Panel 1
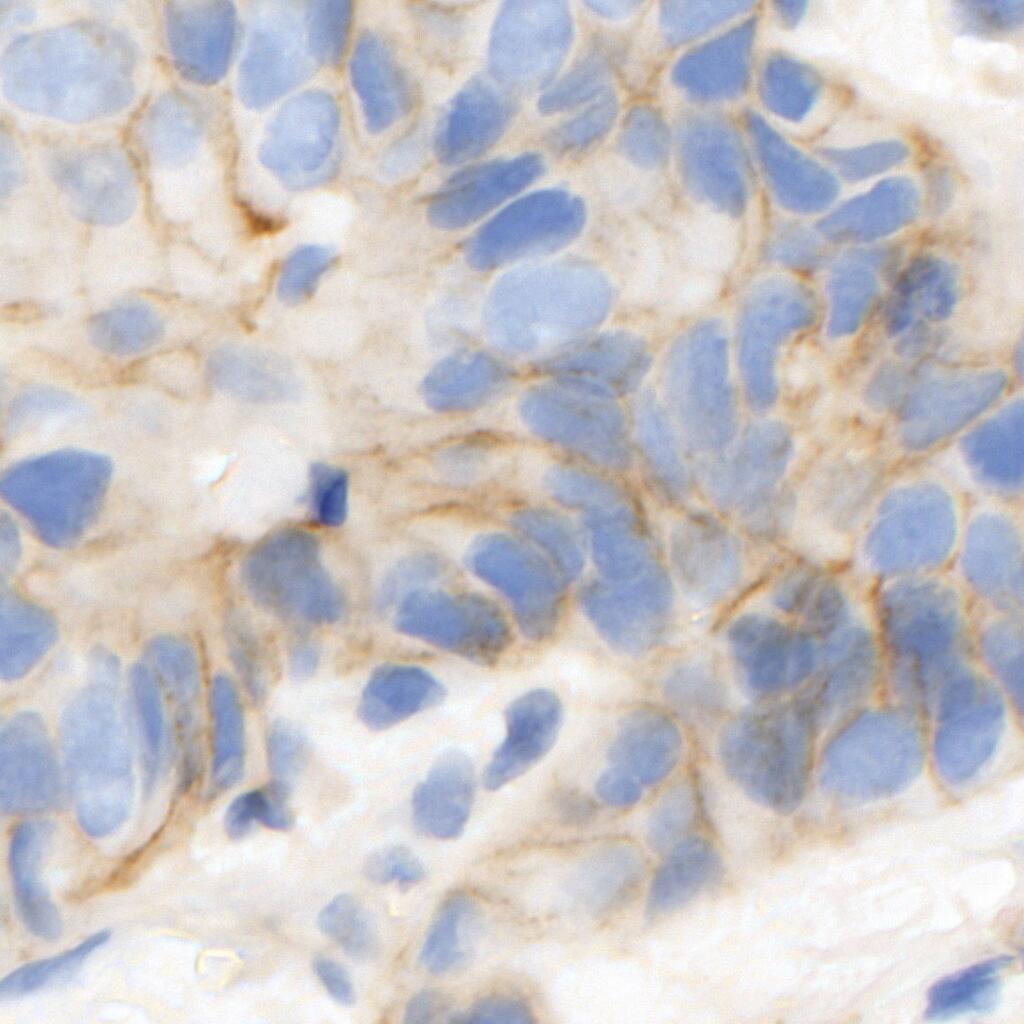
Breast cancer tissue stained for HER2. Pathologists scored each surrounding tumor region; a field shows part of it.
HER2 score of the region: 1+, negative. This score means faint or weak, incomplete membrane staining. One field does not decide a patient's score, which is read over all tumor cells in the specimen.
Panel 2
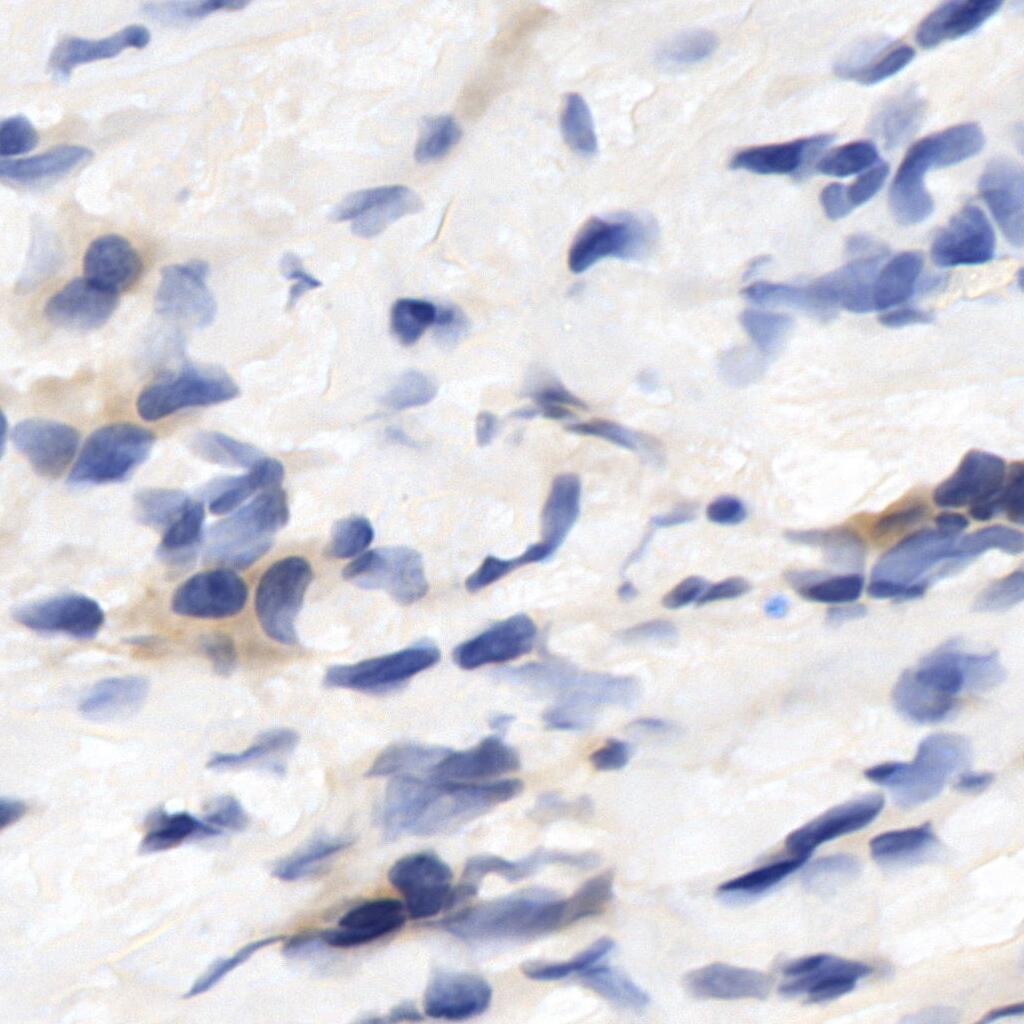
The region scores 0, which is negative.
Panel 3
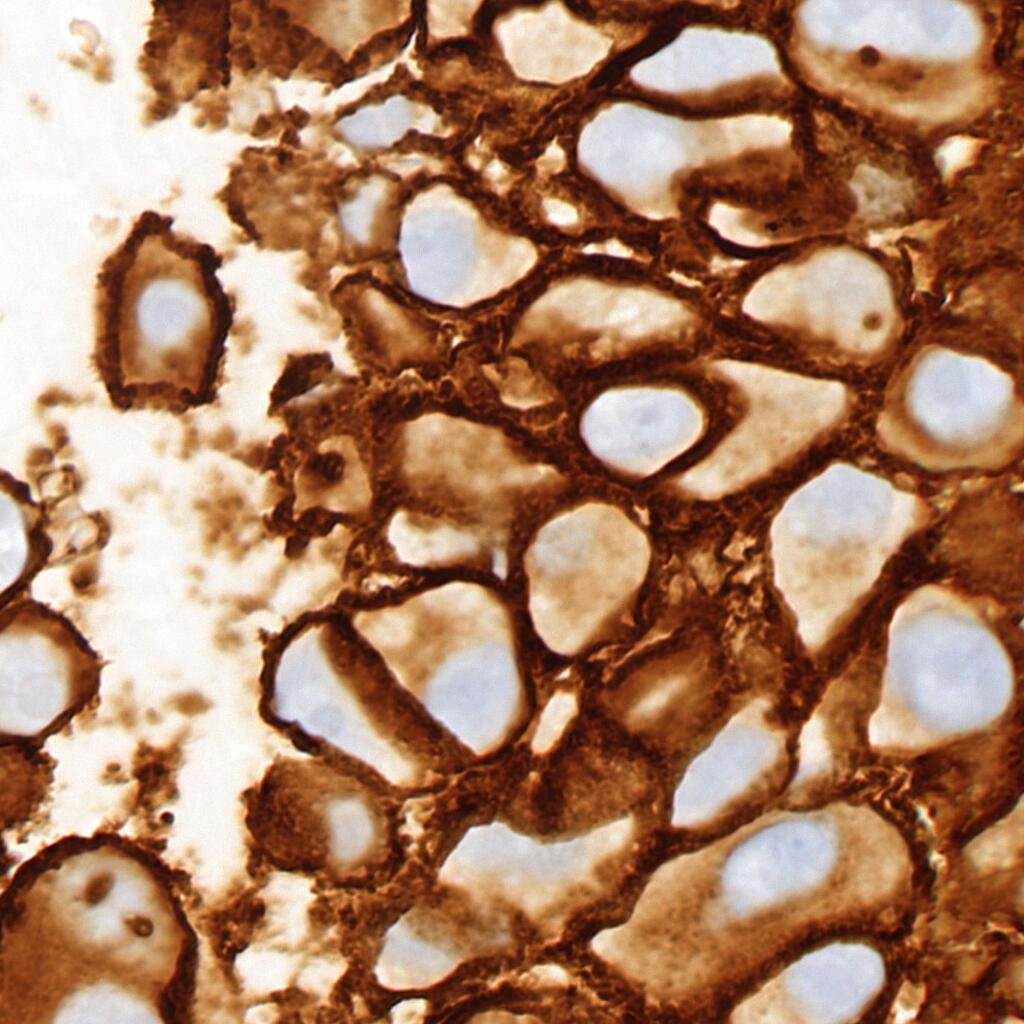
Region's HER2 IHC score: 3+, positive. This score means strong, complete circumferential membrane staining in more than 10% of tumor cells.